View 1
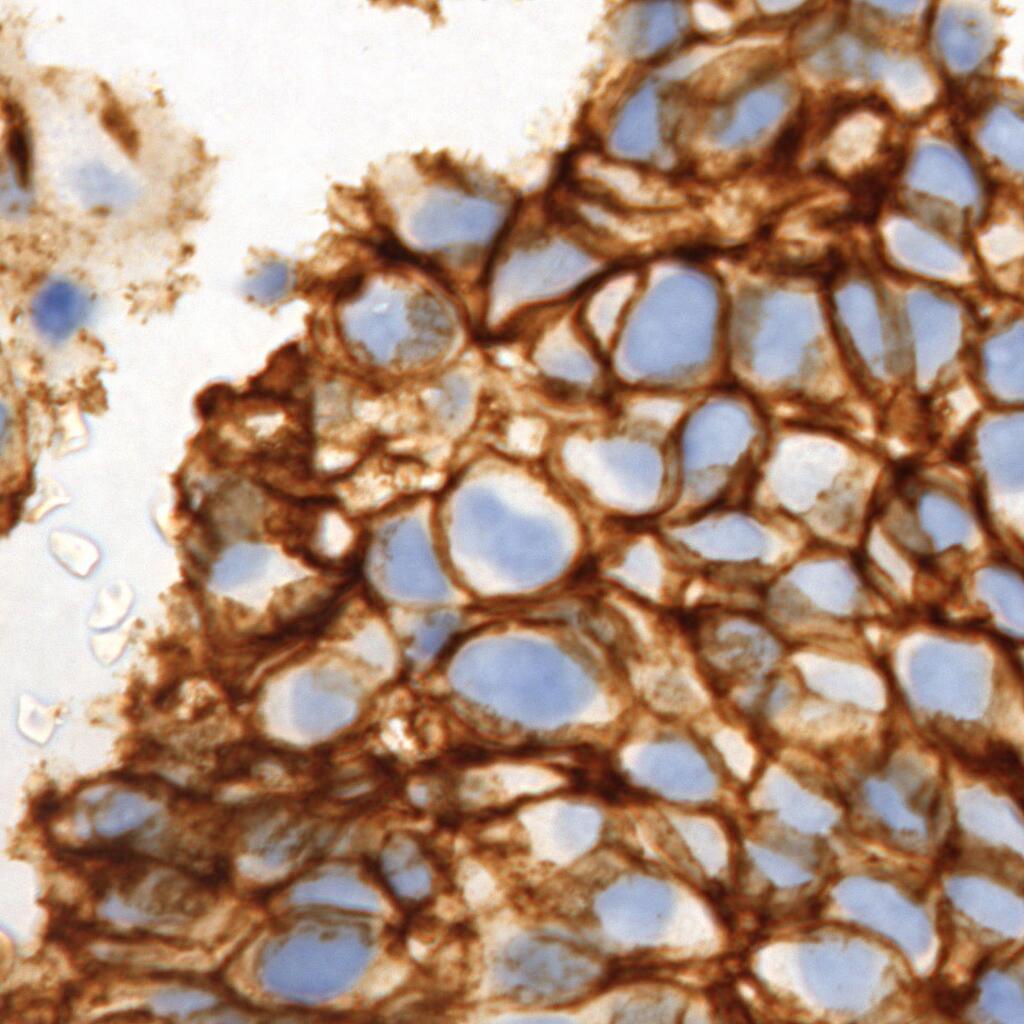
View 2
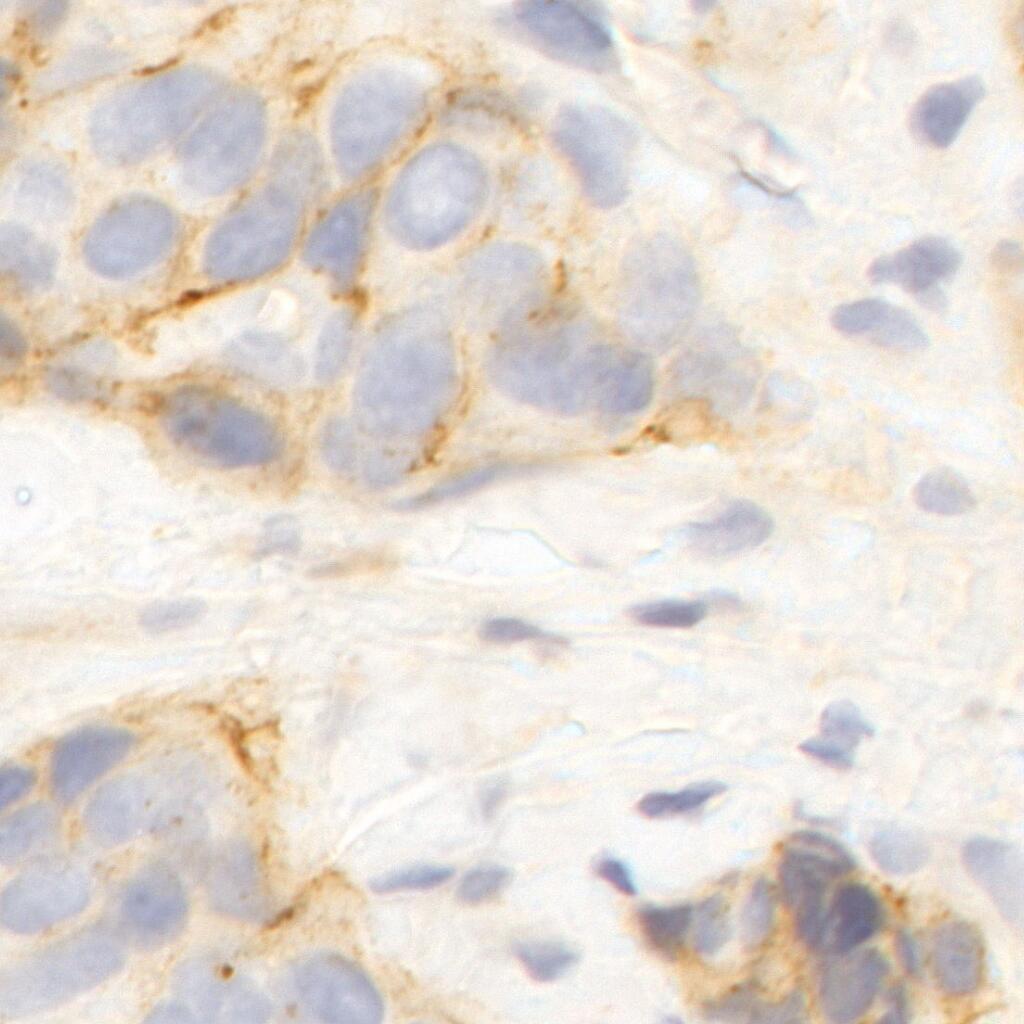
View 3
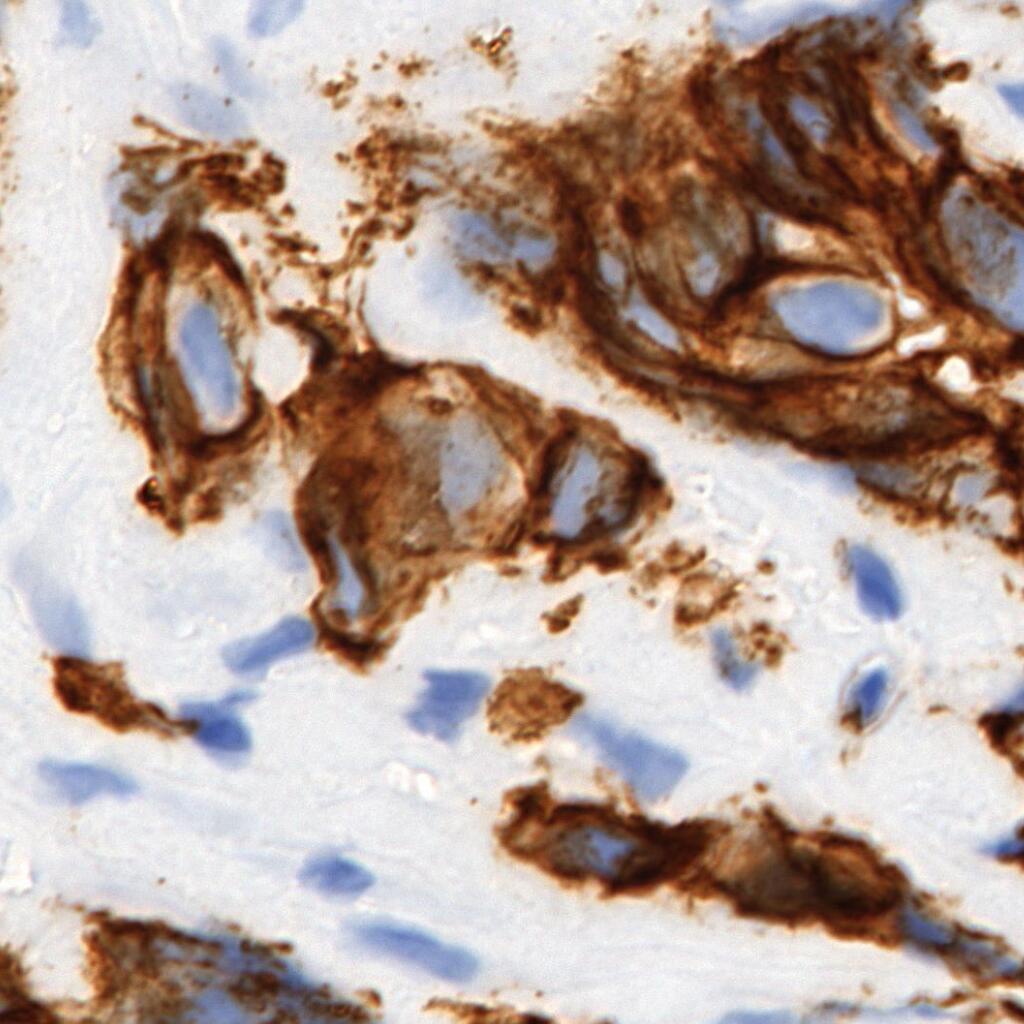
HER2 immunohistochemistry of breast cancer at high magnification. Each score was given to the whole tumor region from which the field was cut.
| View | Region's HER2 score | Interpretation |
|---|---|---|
| 1 | 3+ | positive |
| 2 | 1+ | negative |
| 3 | 3+ | positive |